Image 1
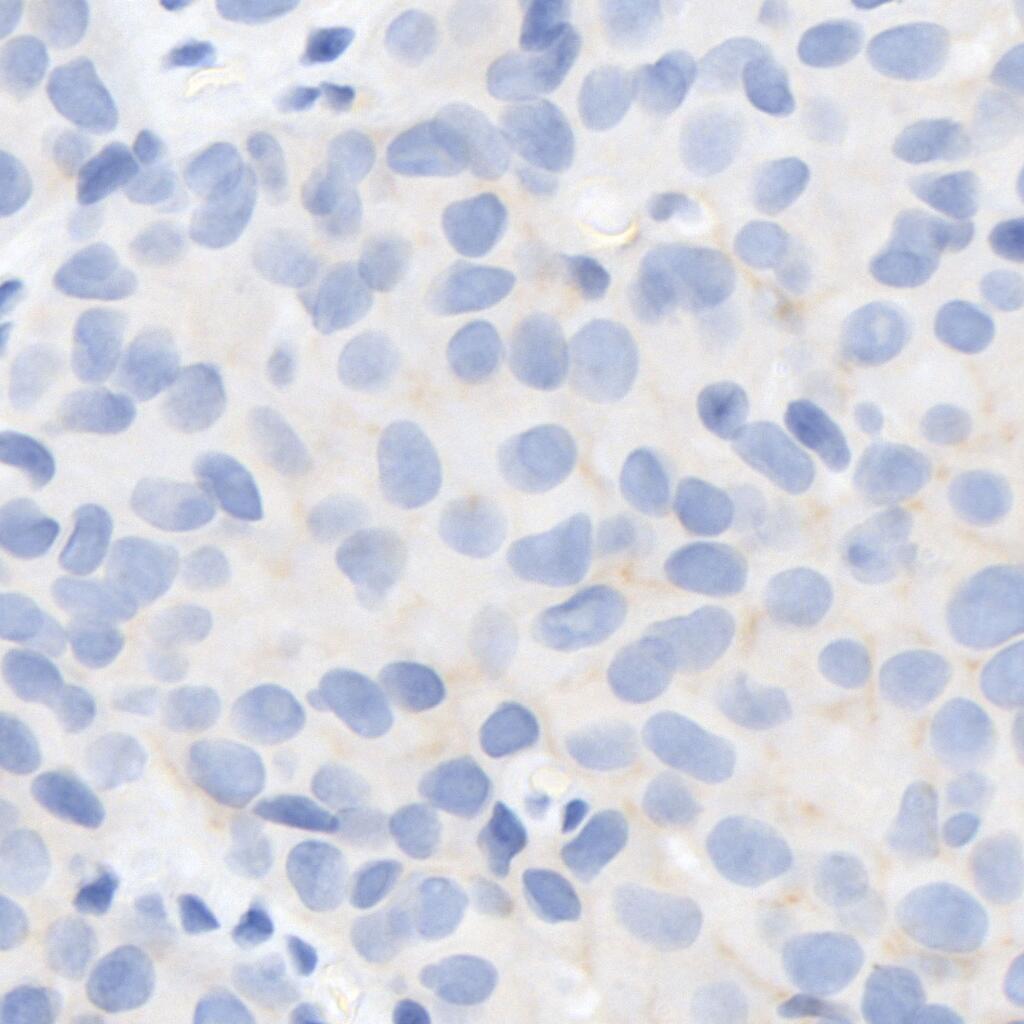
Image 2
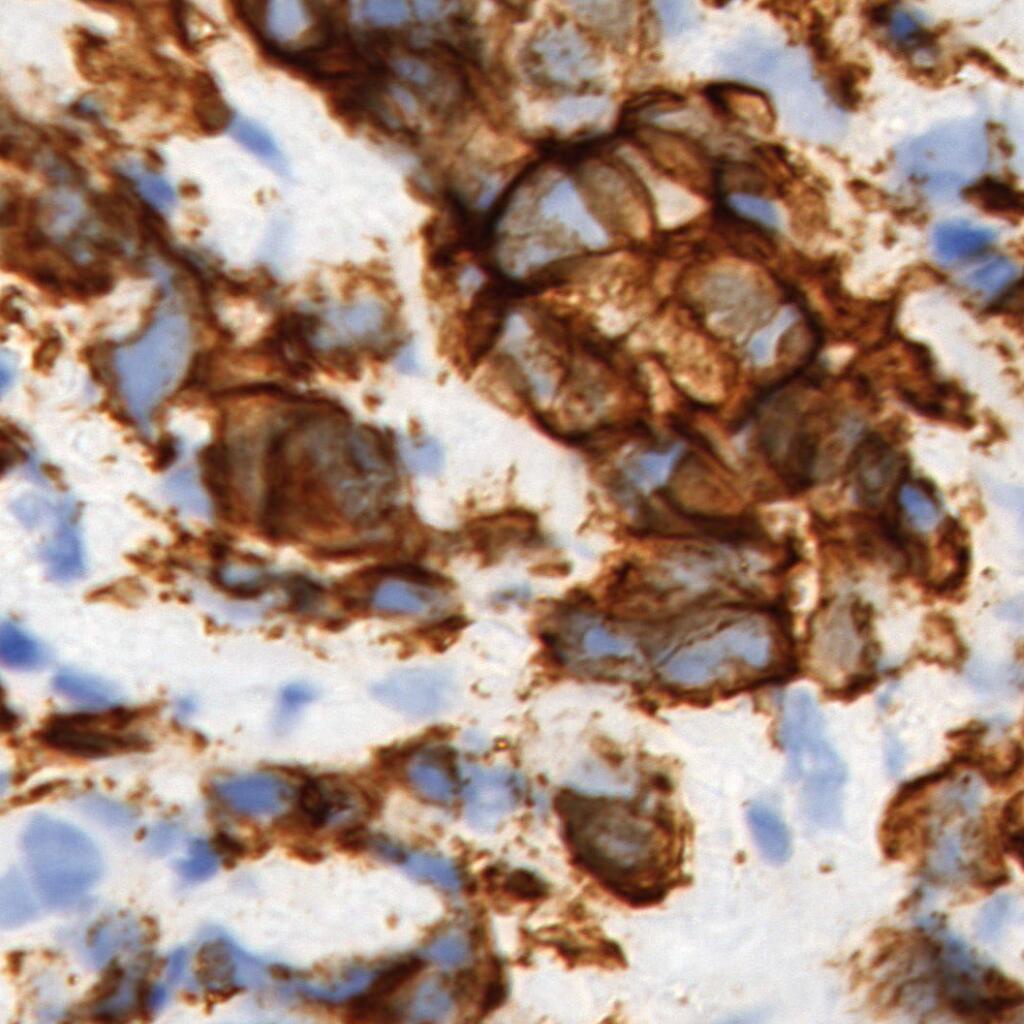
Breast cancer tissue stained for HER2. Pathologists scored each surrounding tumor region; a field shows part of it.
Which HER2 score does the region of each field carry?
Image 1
IHC score of the tumor region: 0 (negative).
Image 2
Region's HER2 IHC score: 3+, positive. This score means intense, complete circumferential membrane staining in over 10% of tumor cells.